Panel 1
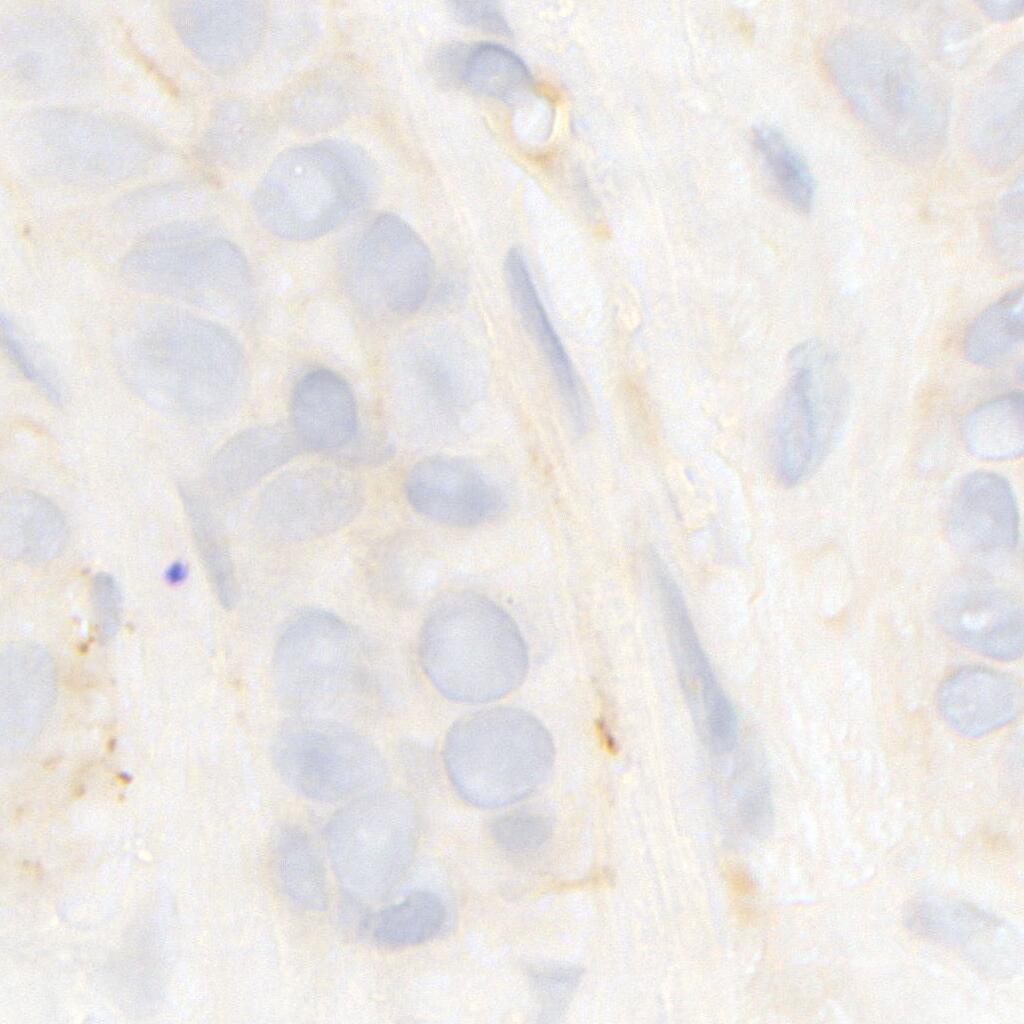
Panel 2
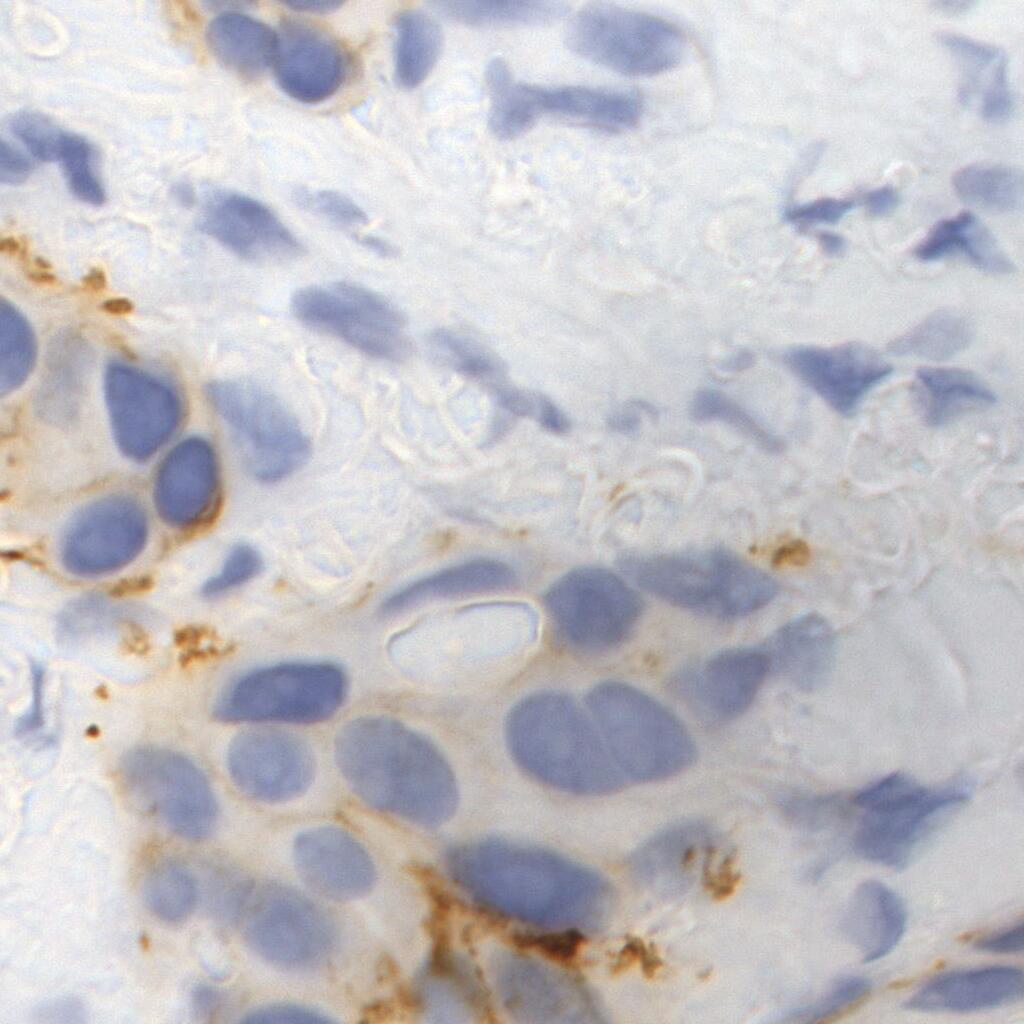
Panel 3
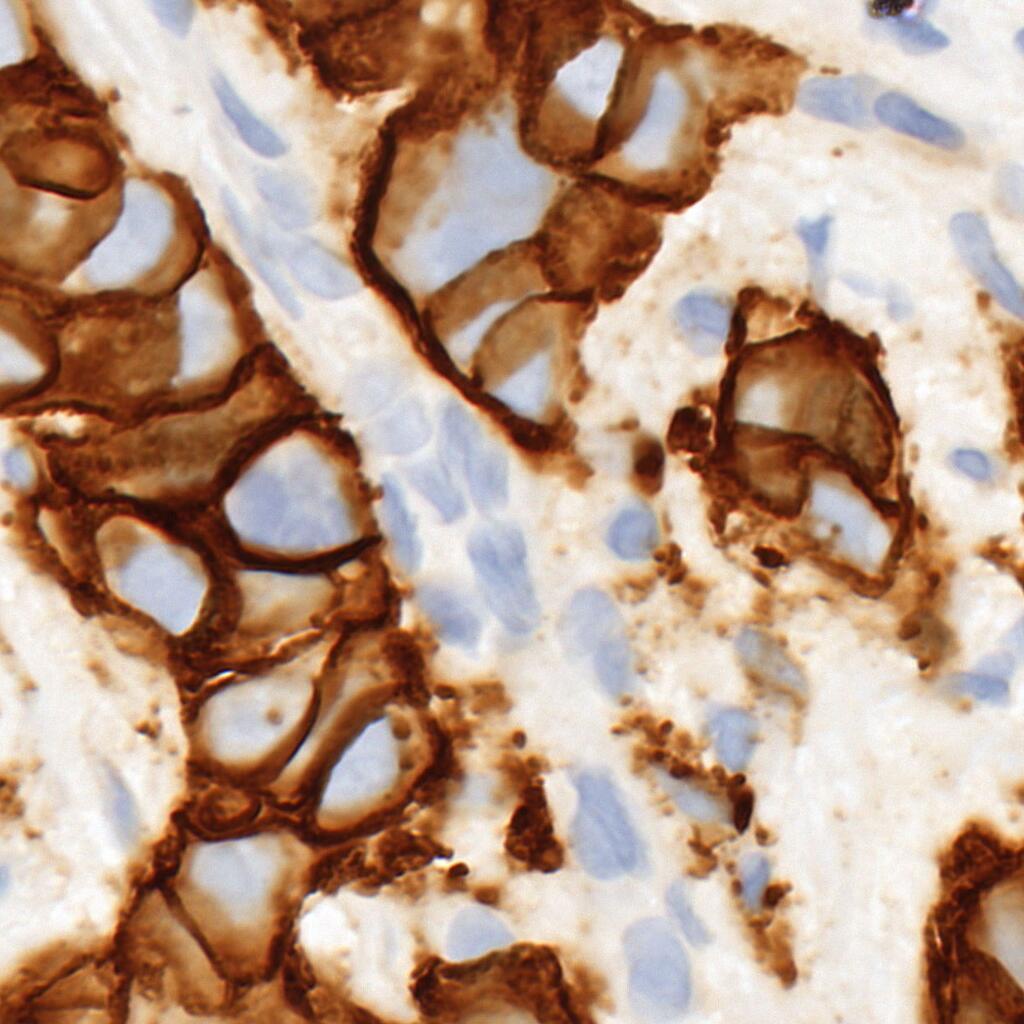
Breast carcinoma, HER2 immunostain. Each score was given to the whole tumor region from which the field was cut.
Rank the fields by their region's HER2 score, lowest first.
Panel 1 (0), Panel 2 (1+), Panel 3 (3+).
Panel 1: negative.
Panel 2: negative.
Panel 3: positive.